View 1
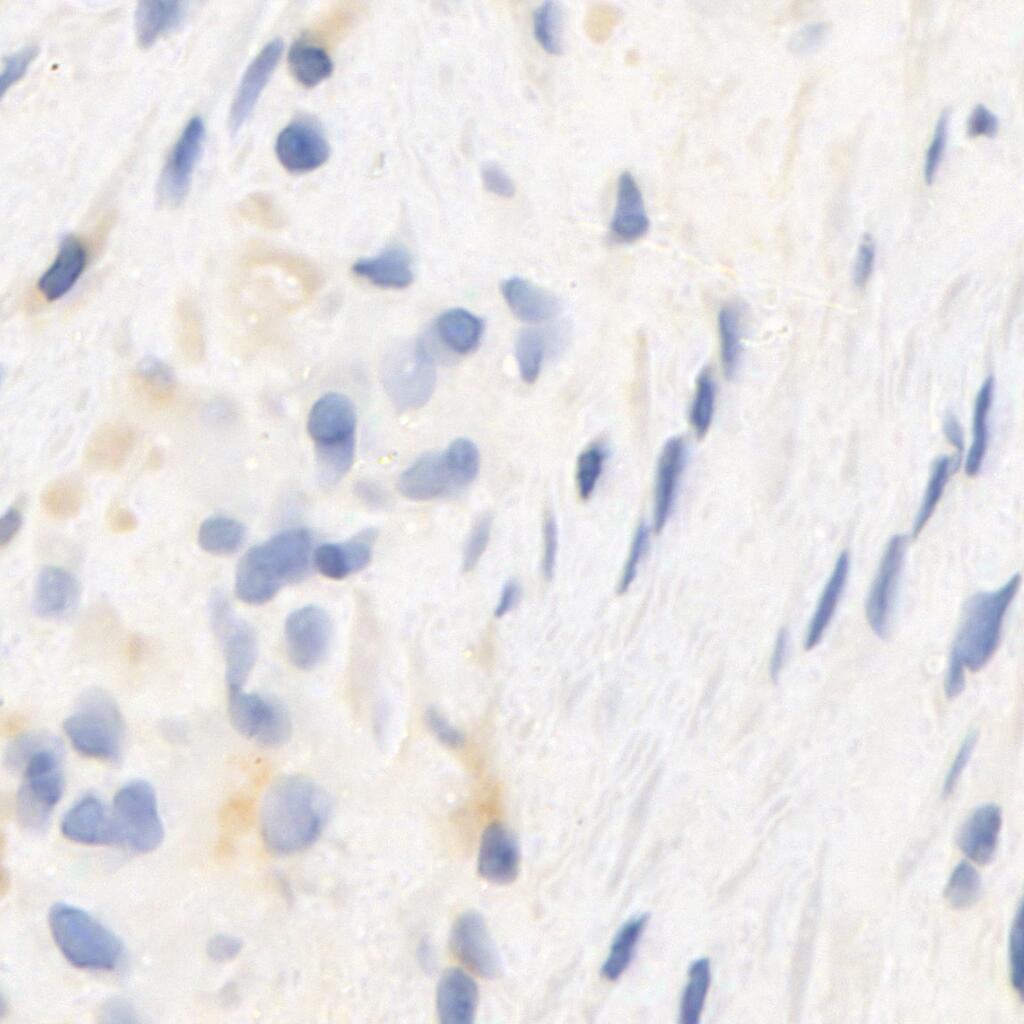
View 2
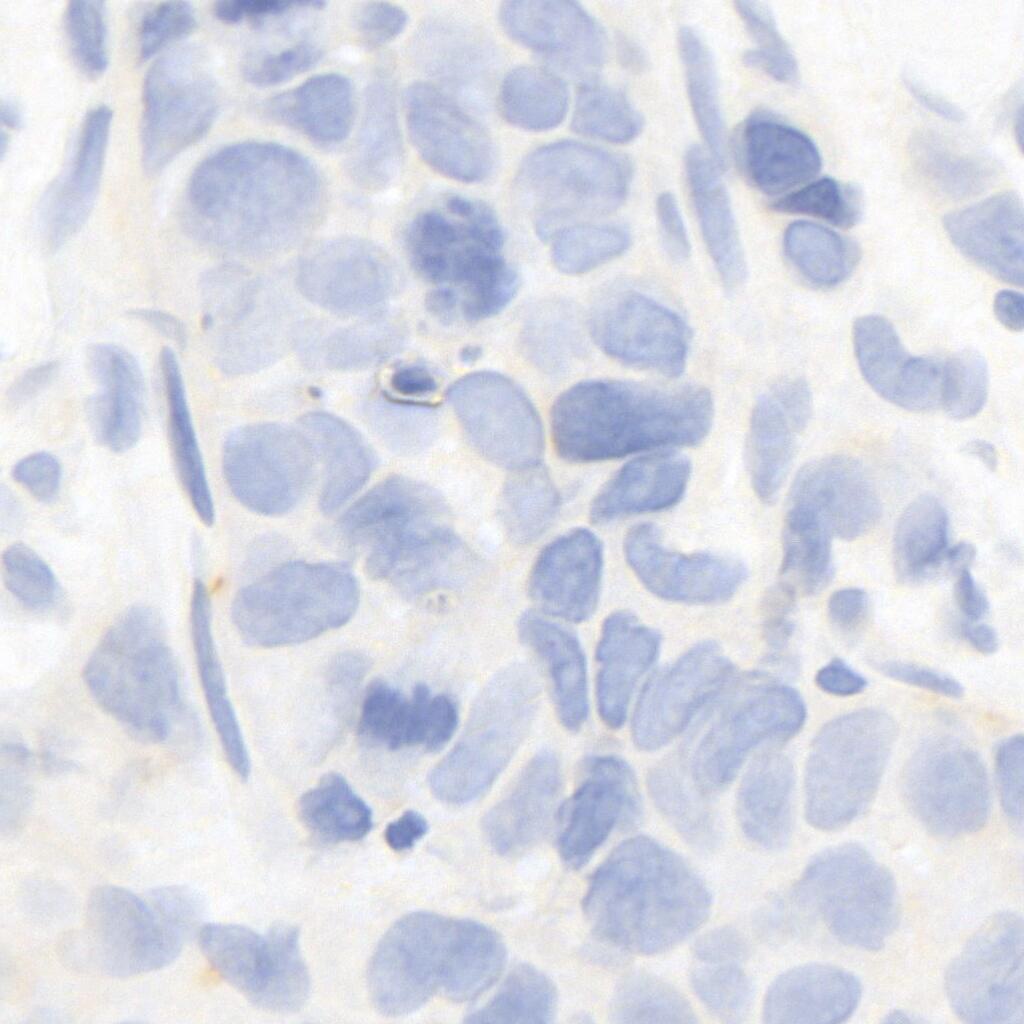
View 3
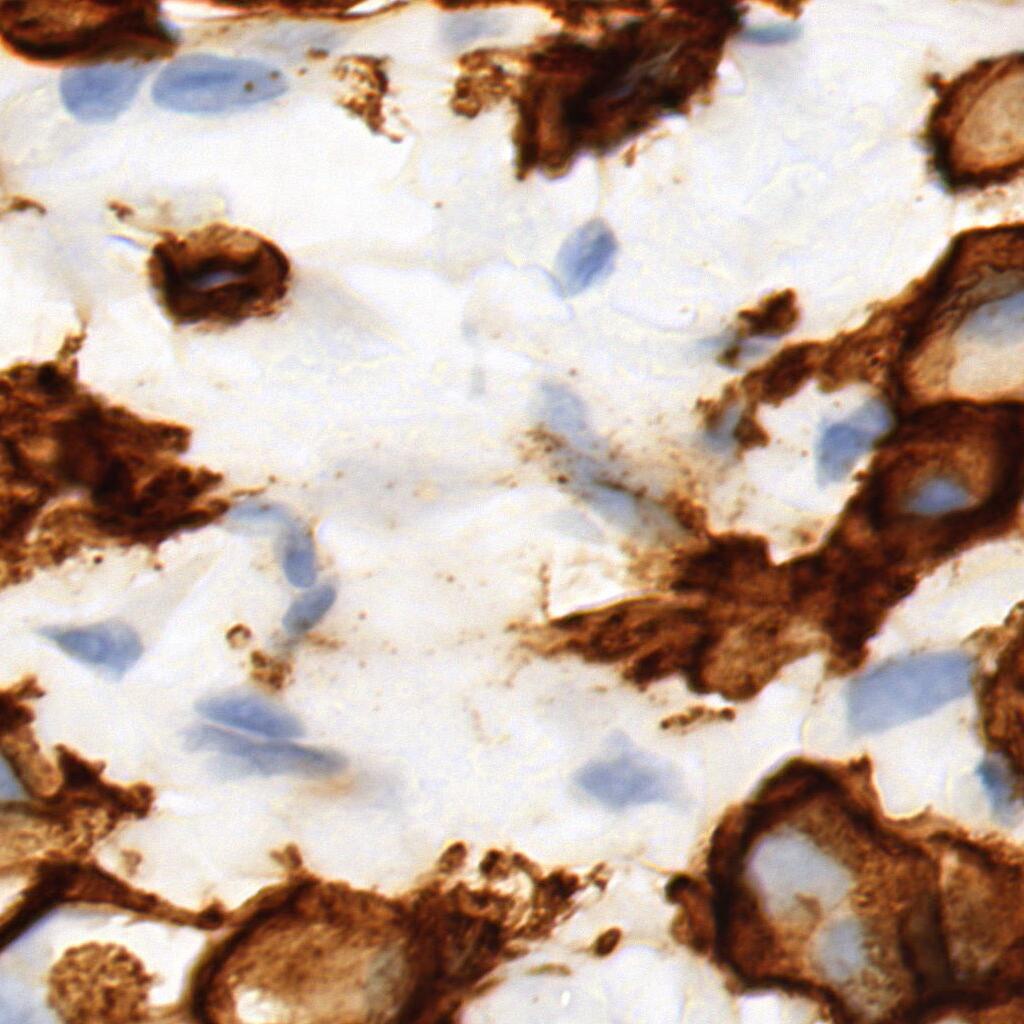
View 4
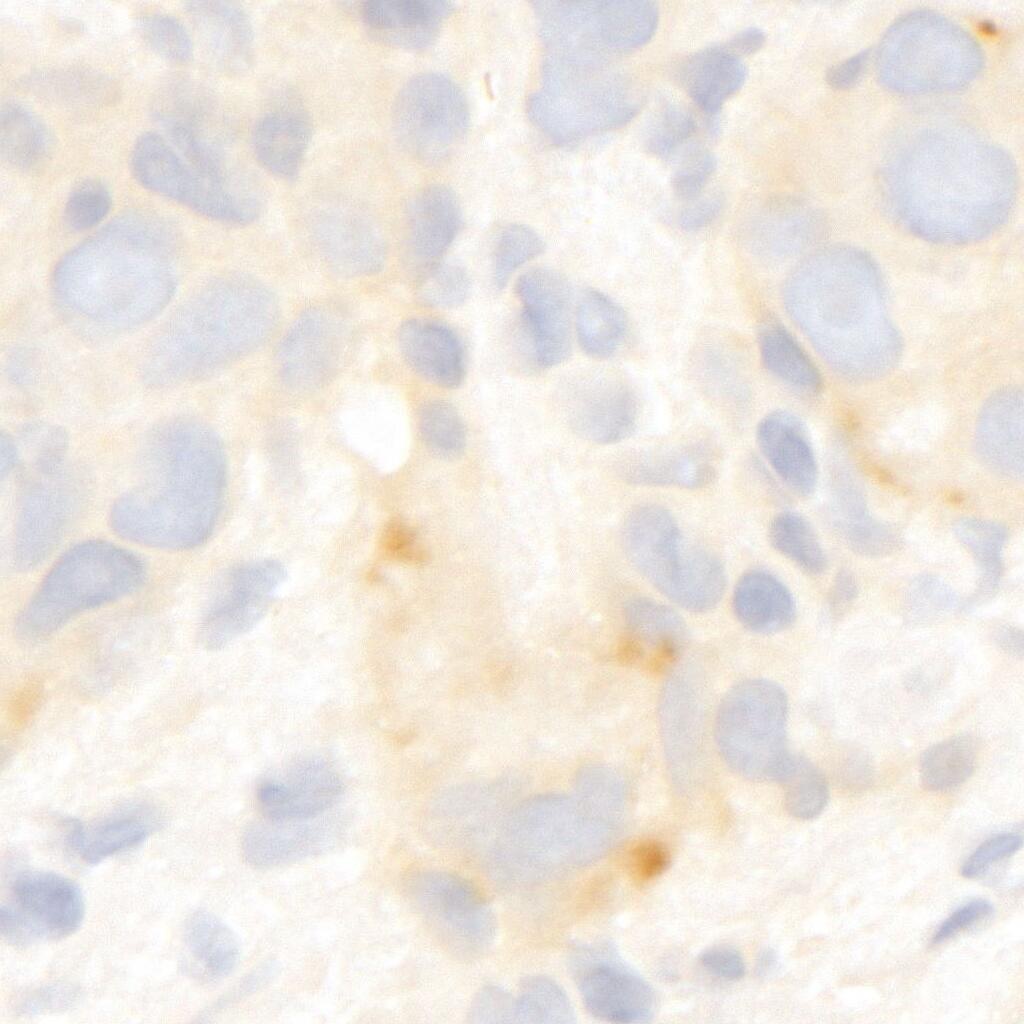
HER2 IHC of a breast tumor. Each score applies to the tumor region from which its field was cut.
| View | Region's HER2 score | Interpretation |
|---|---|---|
| 1 | 1+ | negative |
| 2 | 0 | negative |
| 3 | 3+ | positive |
| 4 | 1+ | negative |